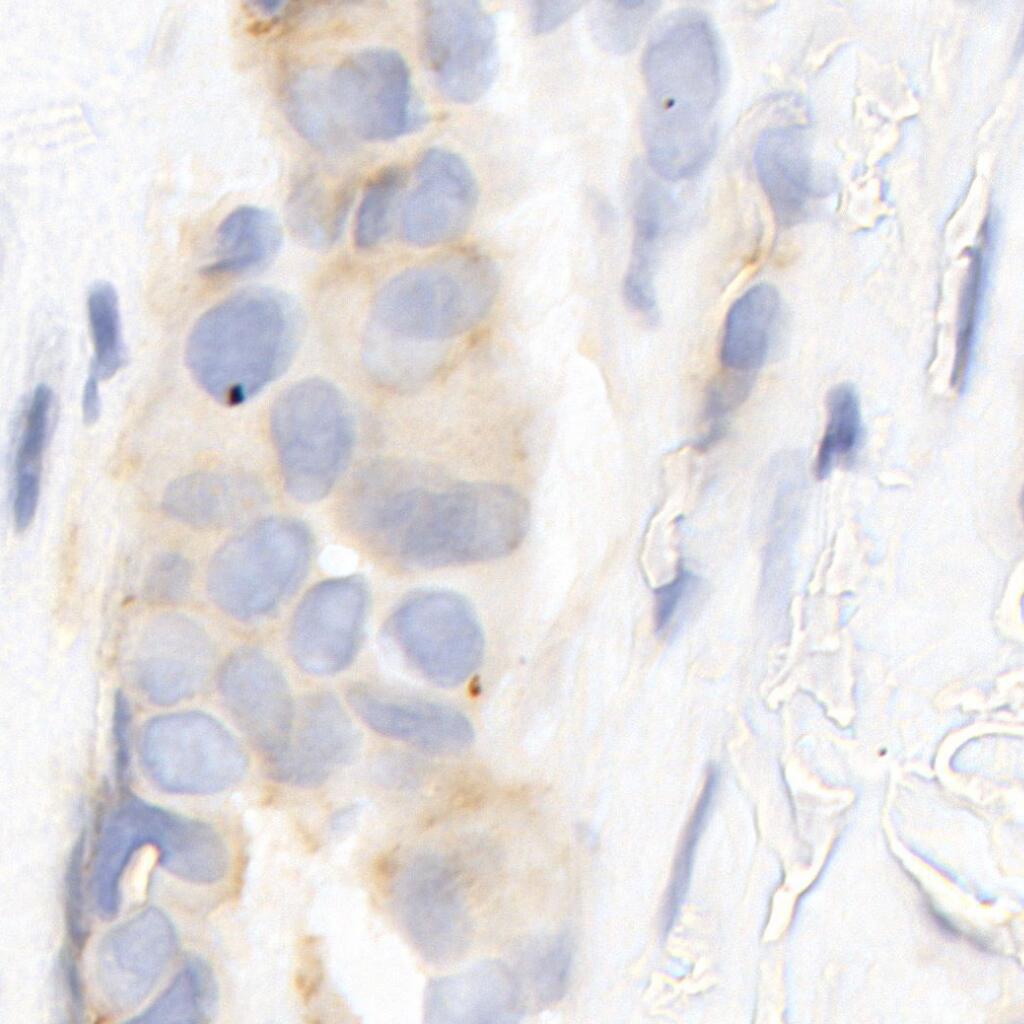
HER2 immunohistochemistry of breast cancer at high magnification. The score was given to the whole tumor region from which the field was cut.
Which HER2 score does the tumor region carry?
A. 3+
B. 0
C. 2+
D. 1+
D. 1+